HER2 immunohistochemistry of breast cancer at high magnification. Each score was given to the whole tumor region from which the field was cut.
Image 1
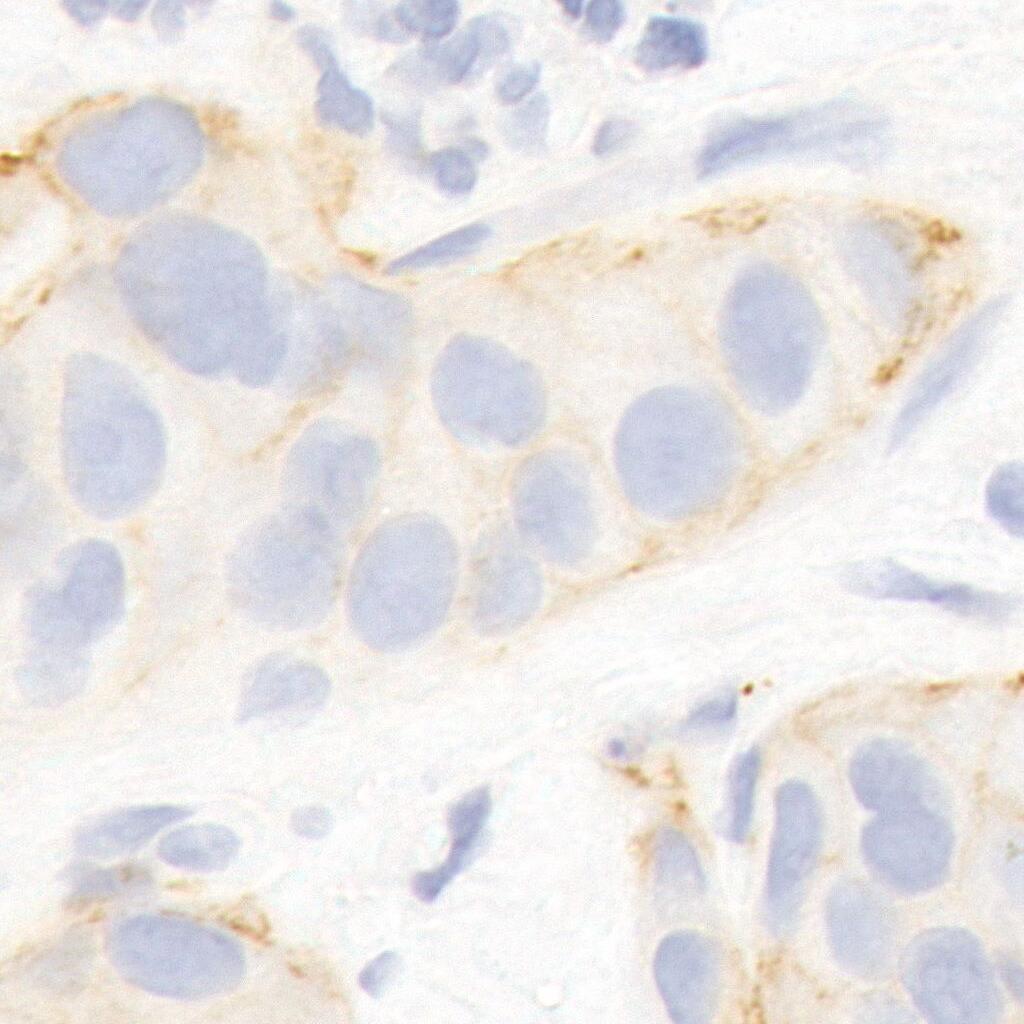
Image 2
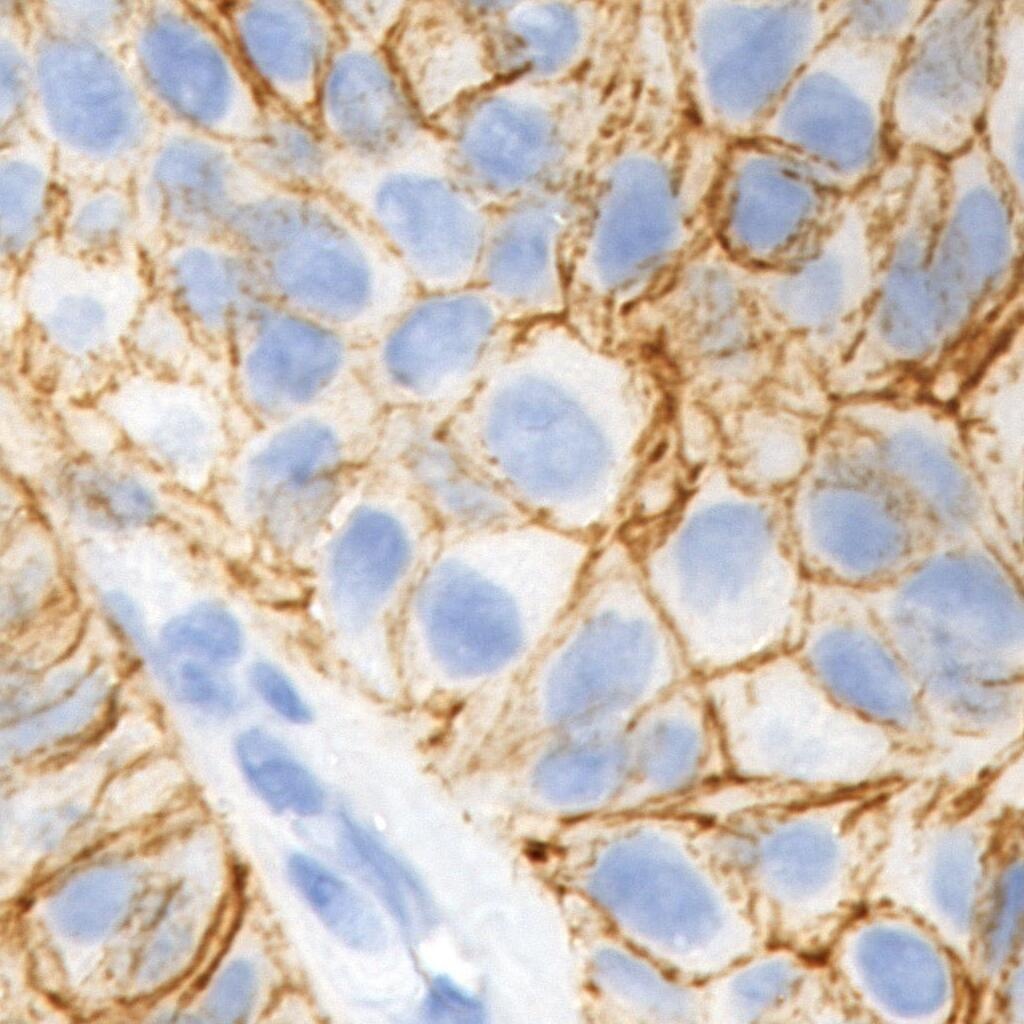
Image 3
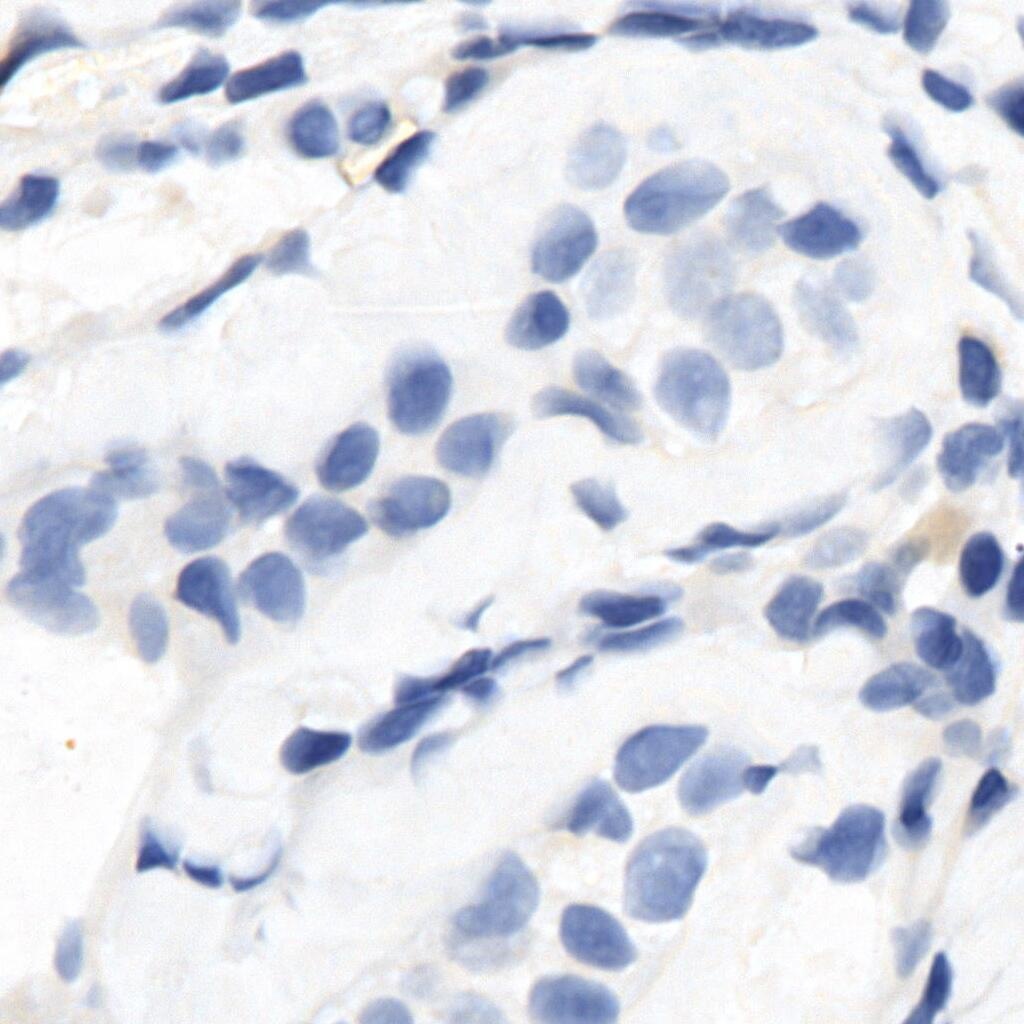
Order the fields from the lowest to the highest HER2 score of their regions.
Image 3 (0), Image 1 (1+), Image 2 (2+).
Image 1: negative.
Image 2: equivocal.
Image 3: negative.